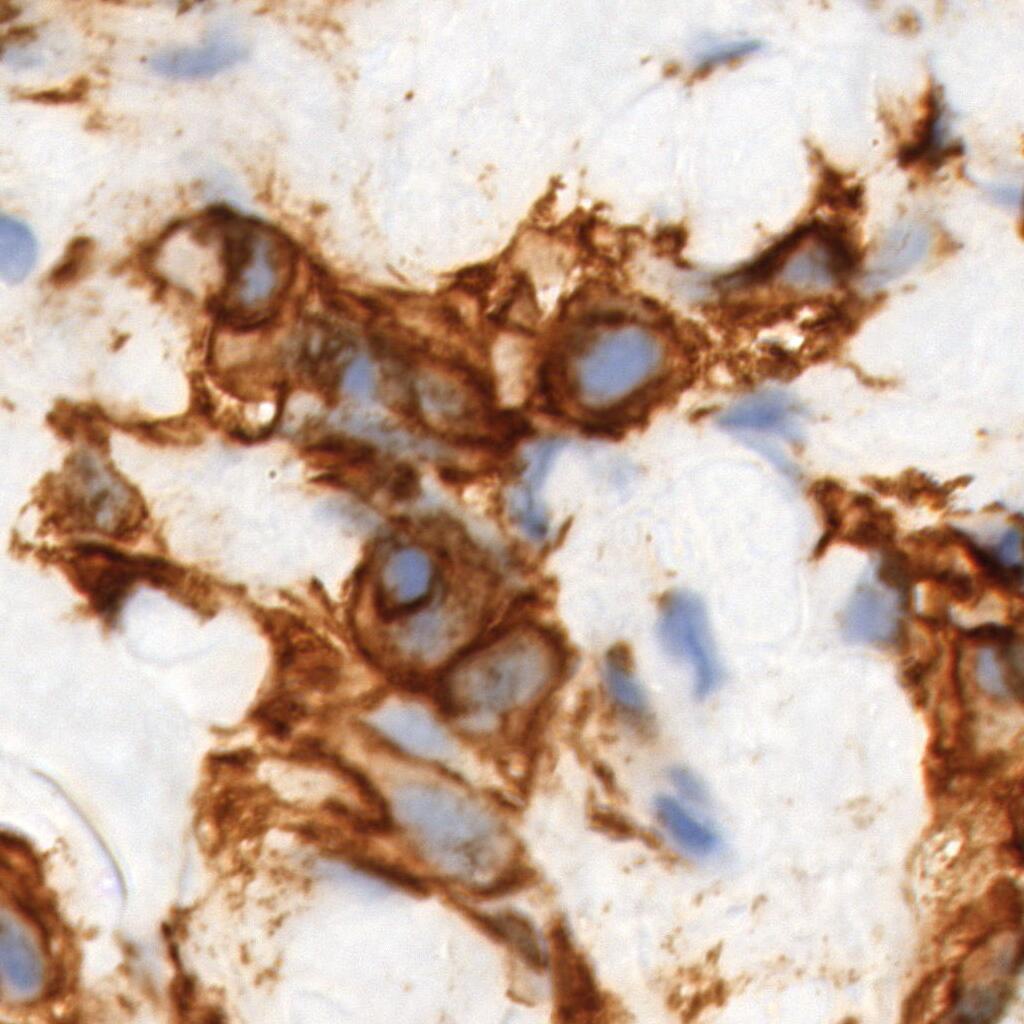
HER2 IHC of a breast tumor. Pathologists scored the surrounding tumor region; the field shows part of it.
The region scores 3+, a score defined as strong, complete circumferential membrane staining in more than 10% of tumor cells. The result is positive. One field does not decide a patient's score, which is read over all tumor cells in the specimen.